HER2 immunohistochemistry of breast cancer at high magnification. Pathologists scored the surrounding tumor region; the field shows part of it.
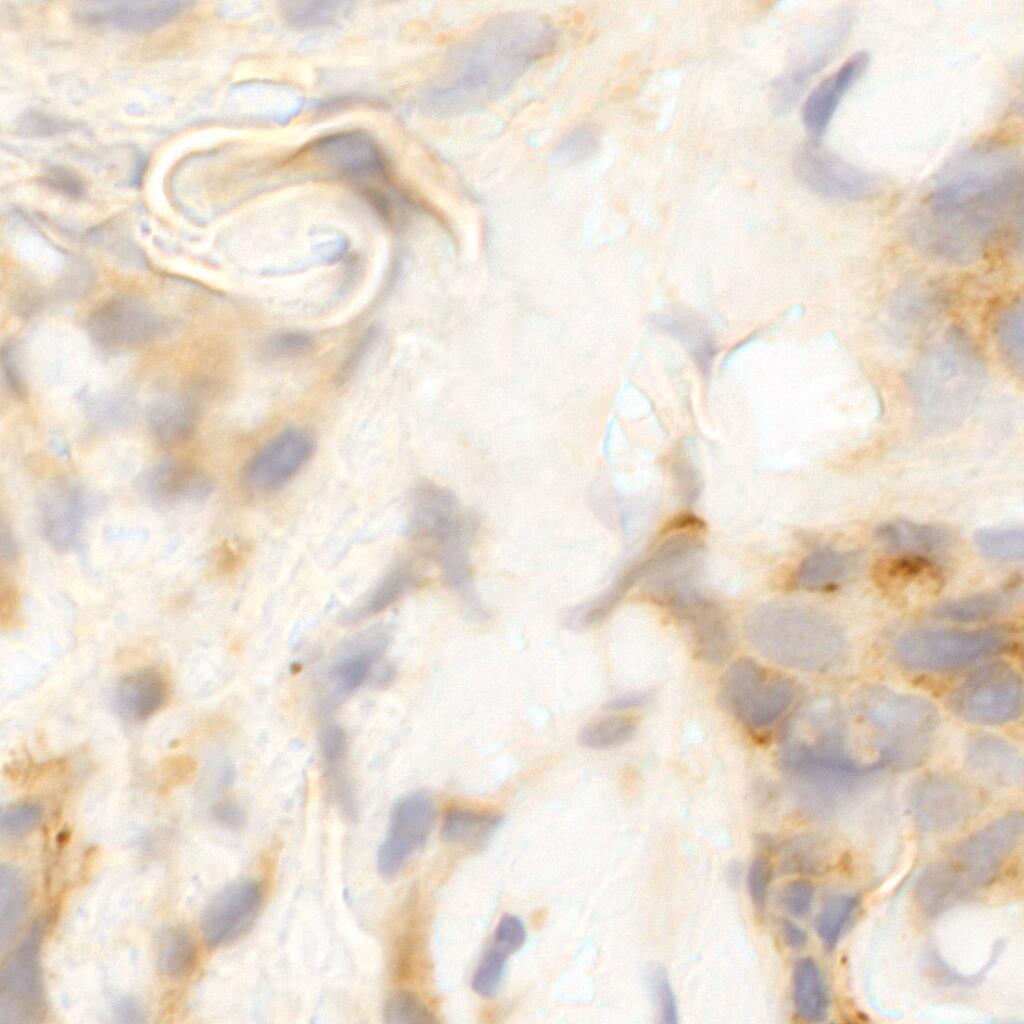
Region's HER2 IHC score: 1+
Interpretation: negative